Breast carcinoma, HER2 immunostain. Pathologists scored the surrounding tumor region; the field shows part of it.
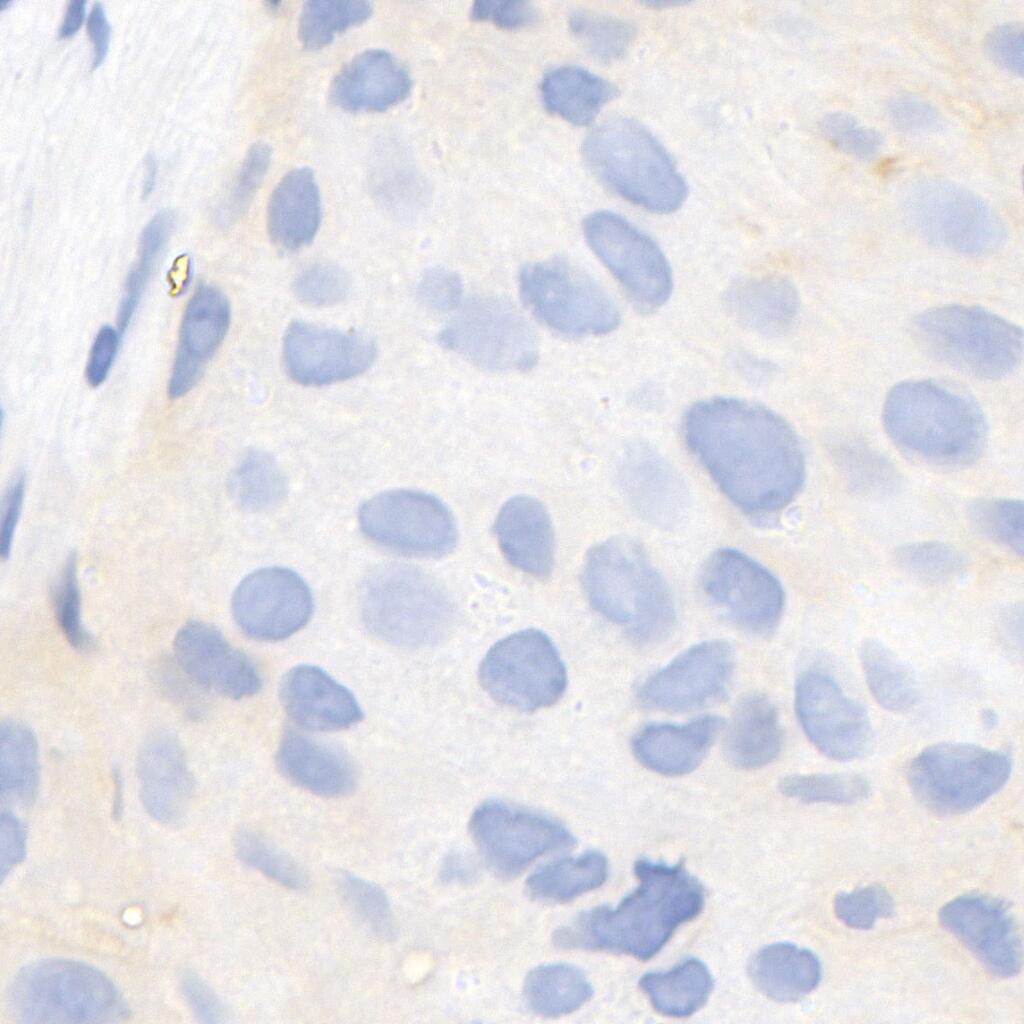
IHC score of the tumor region: 0 (negative).